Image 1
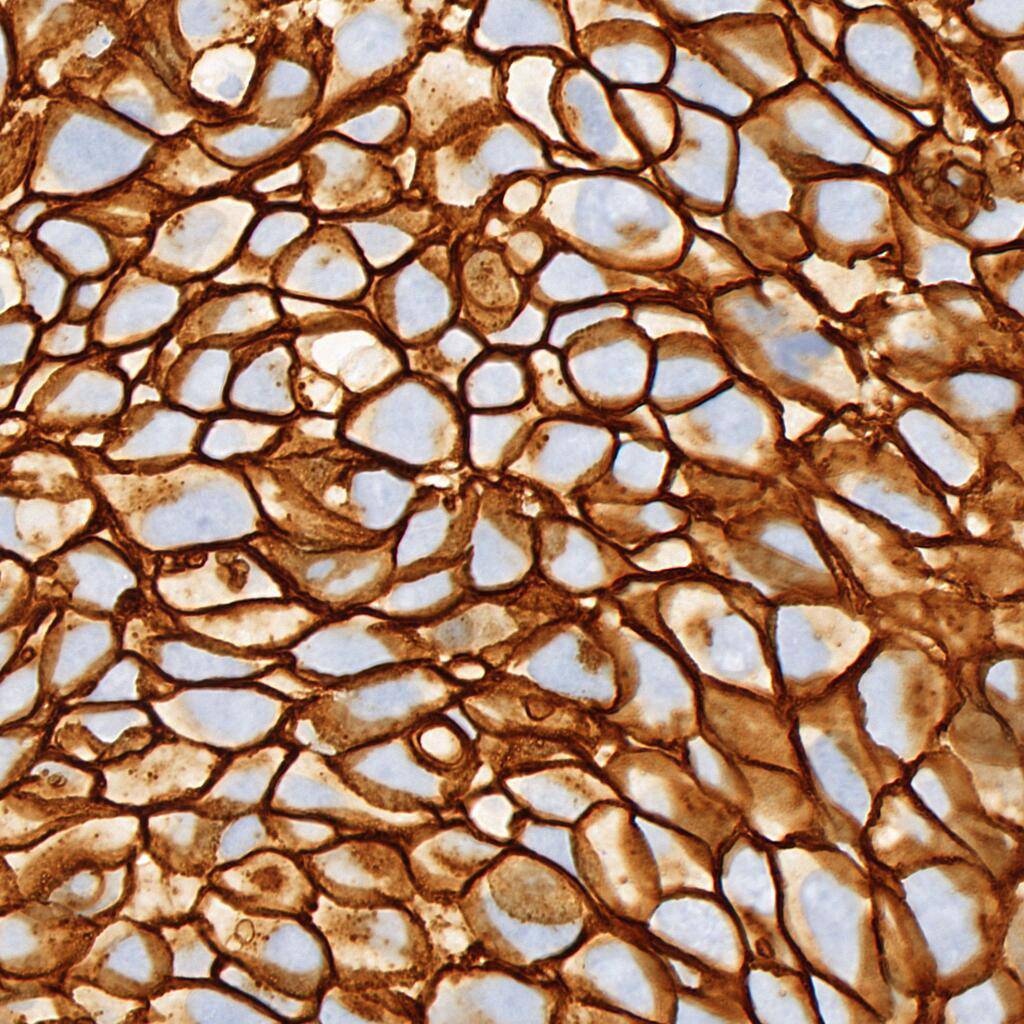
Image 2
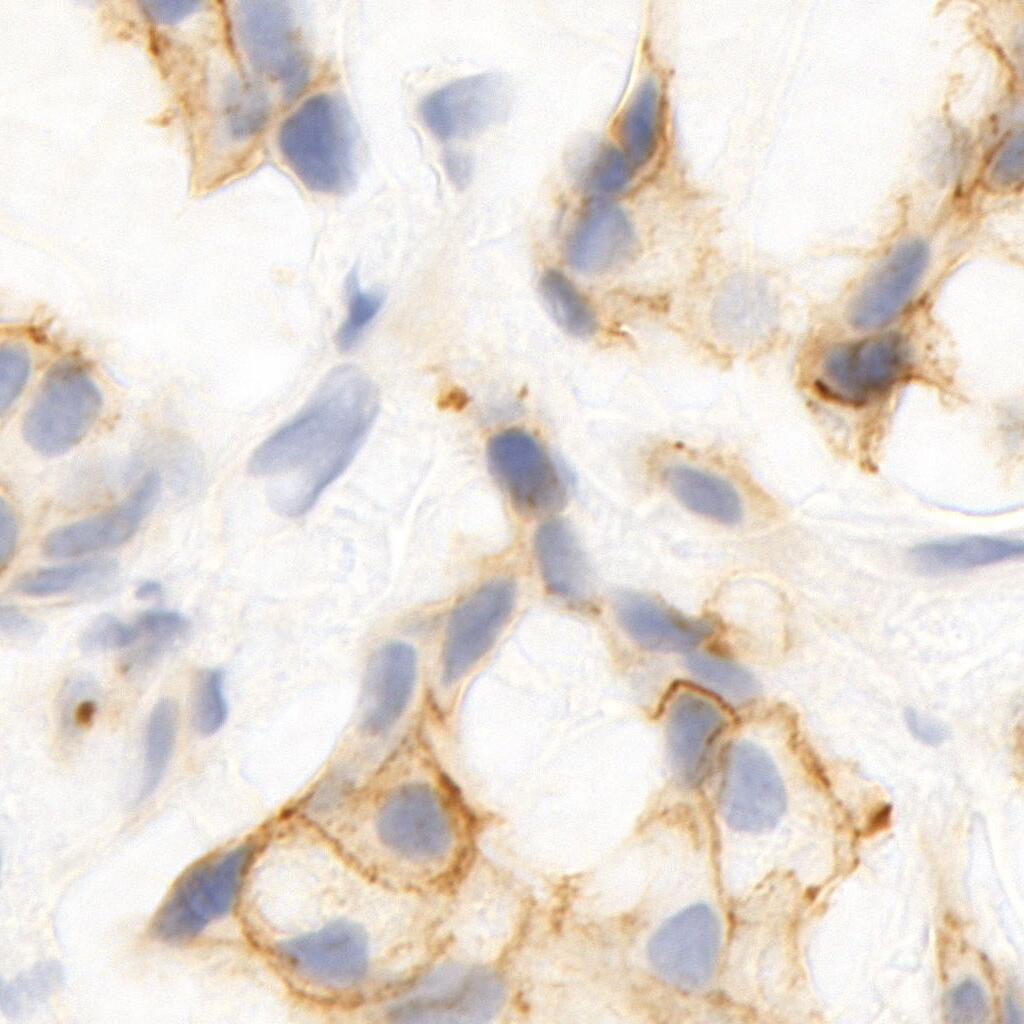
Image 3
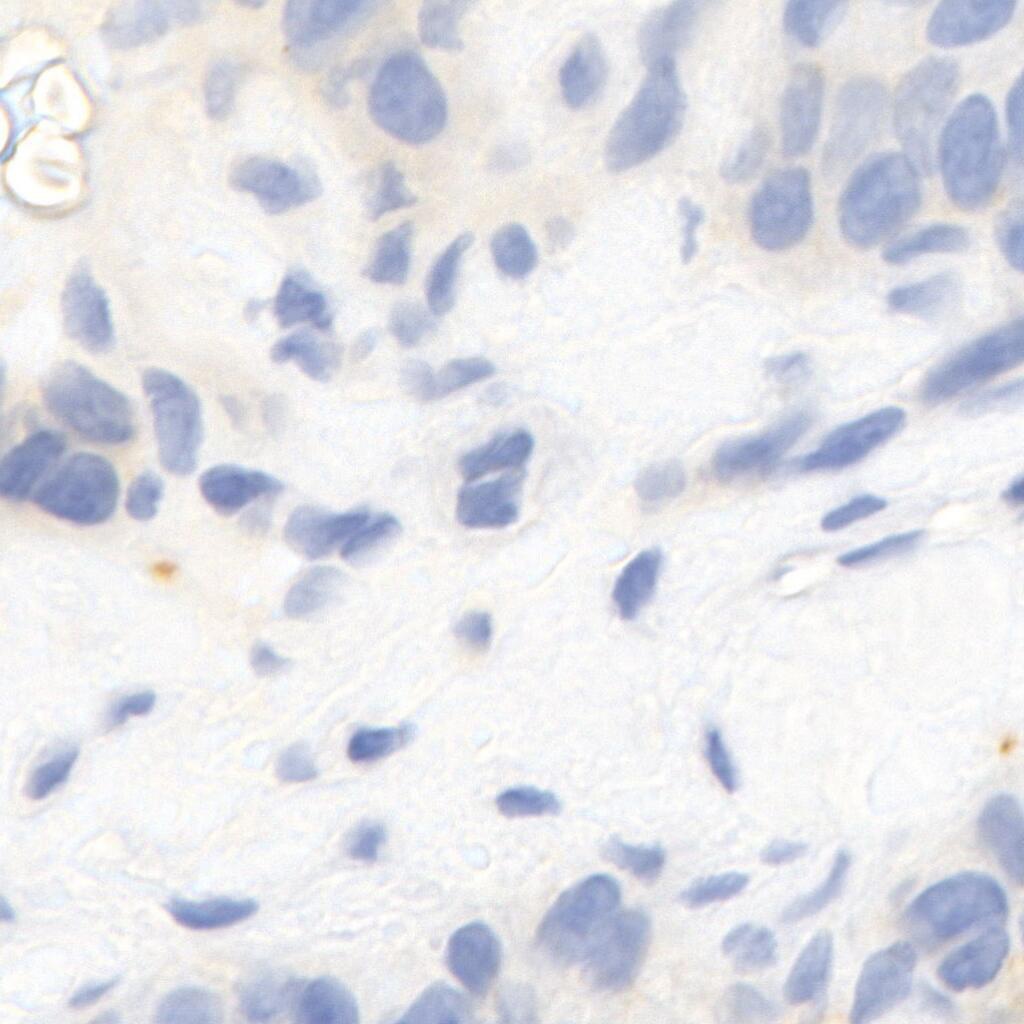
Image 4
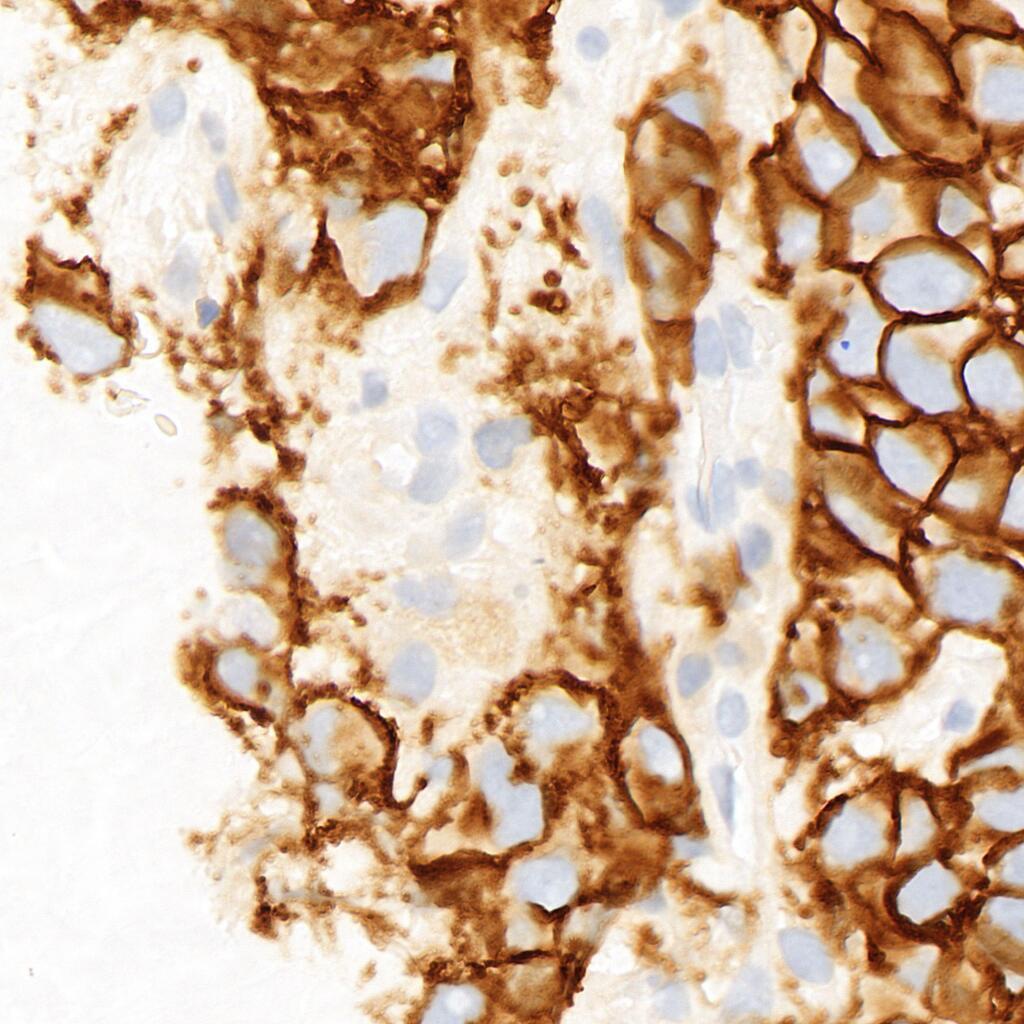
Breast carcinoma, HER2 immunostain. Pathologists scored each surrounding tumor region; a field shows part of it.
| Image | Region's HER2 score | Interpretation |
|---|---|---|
| 1 | 3+ | positive |
| 2 | 1+ | negative |
| 3 | 0 | negative |
| 4 | 3+ | positive |